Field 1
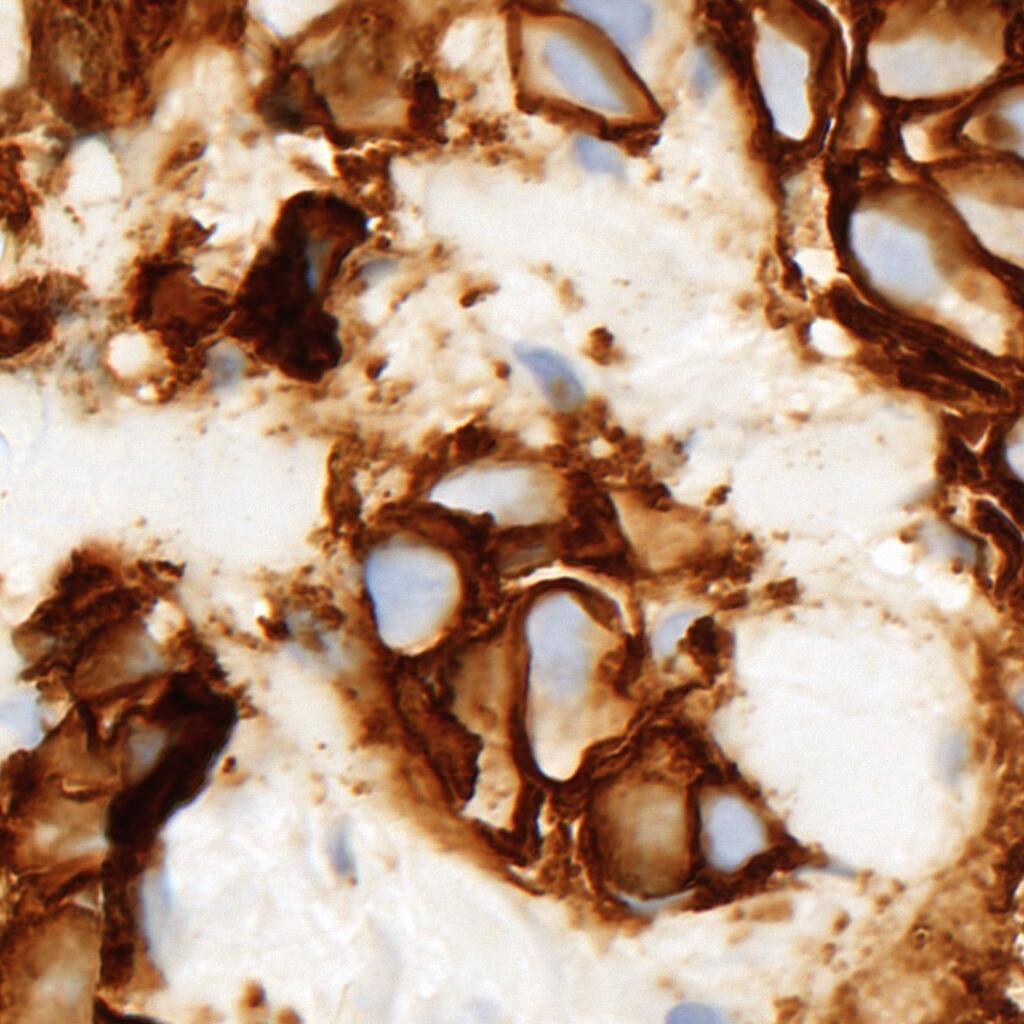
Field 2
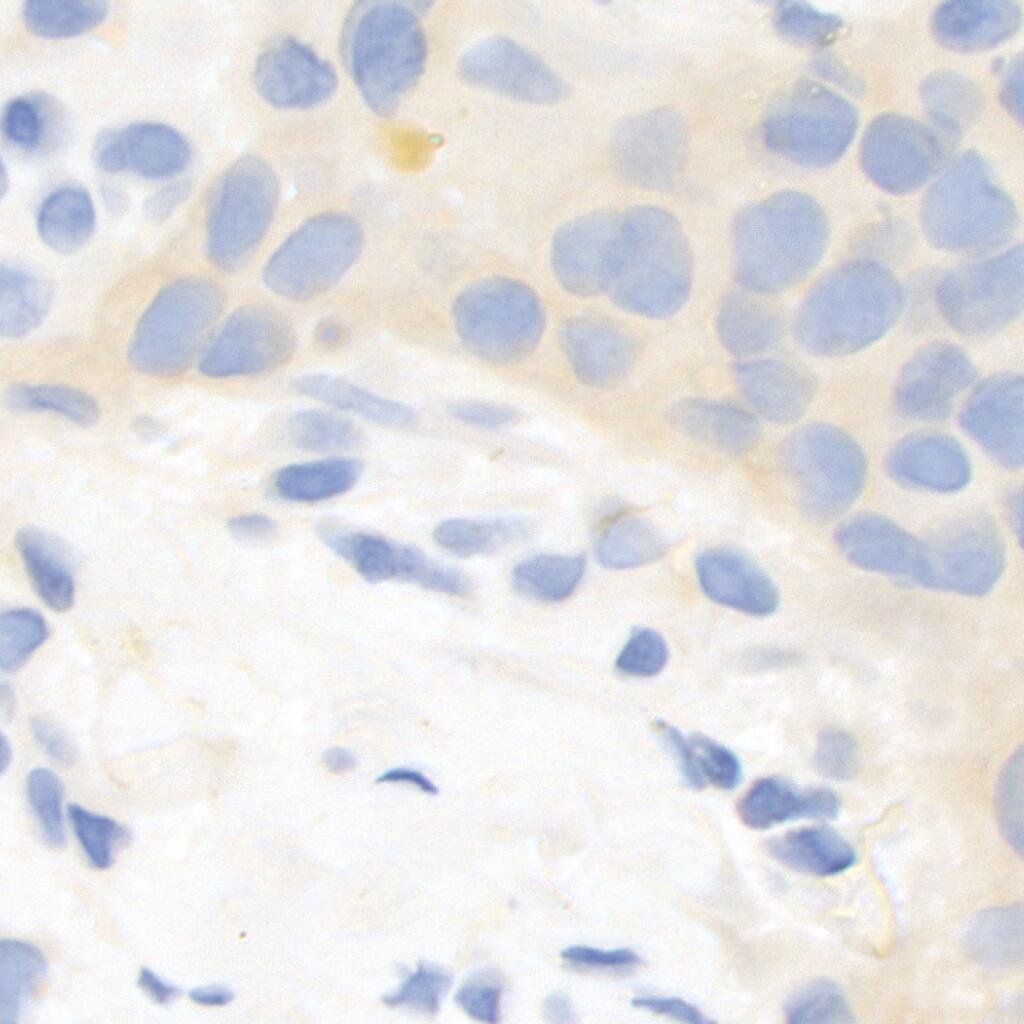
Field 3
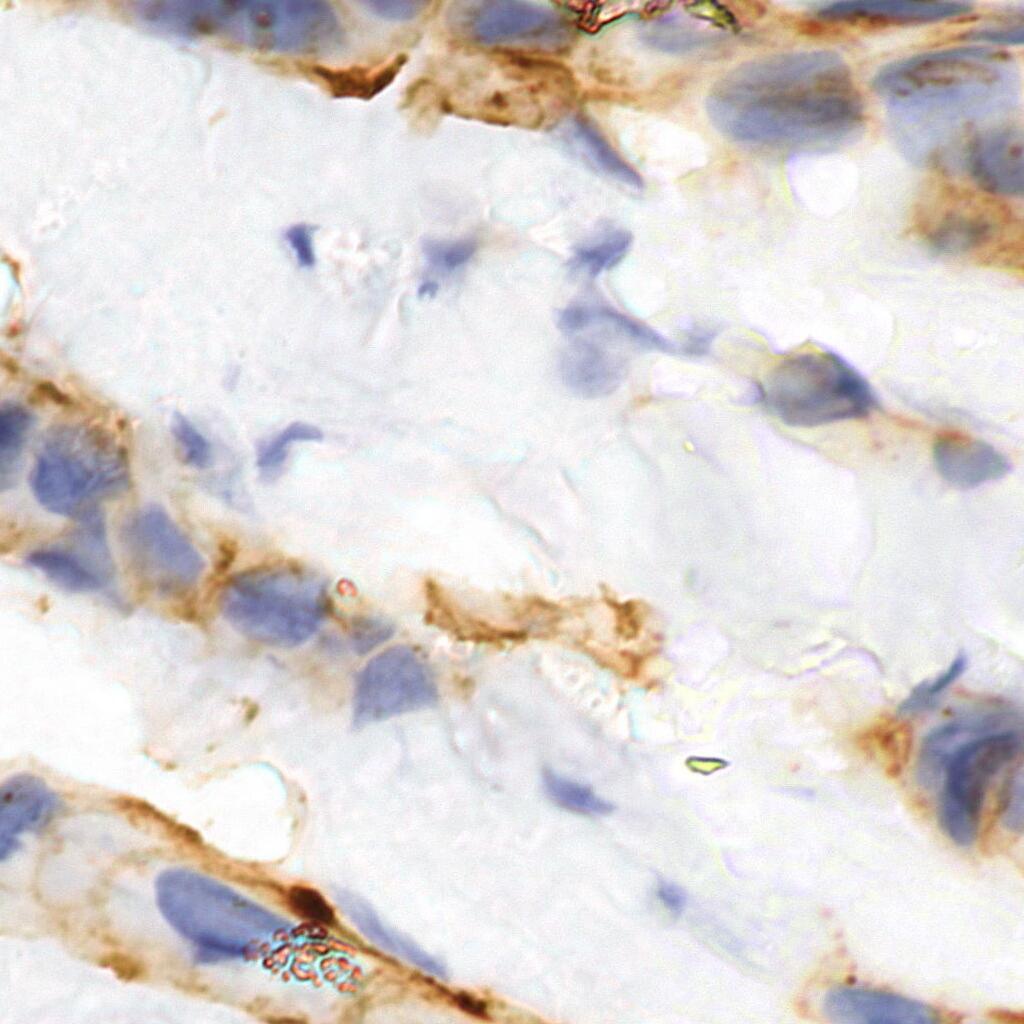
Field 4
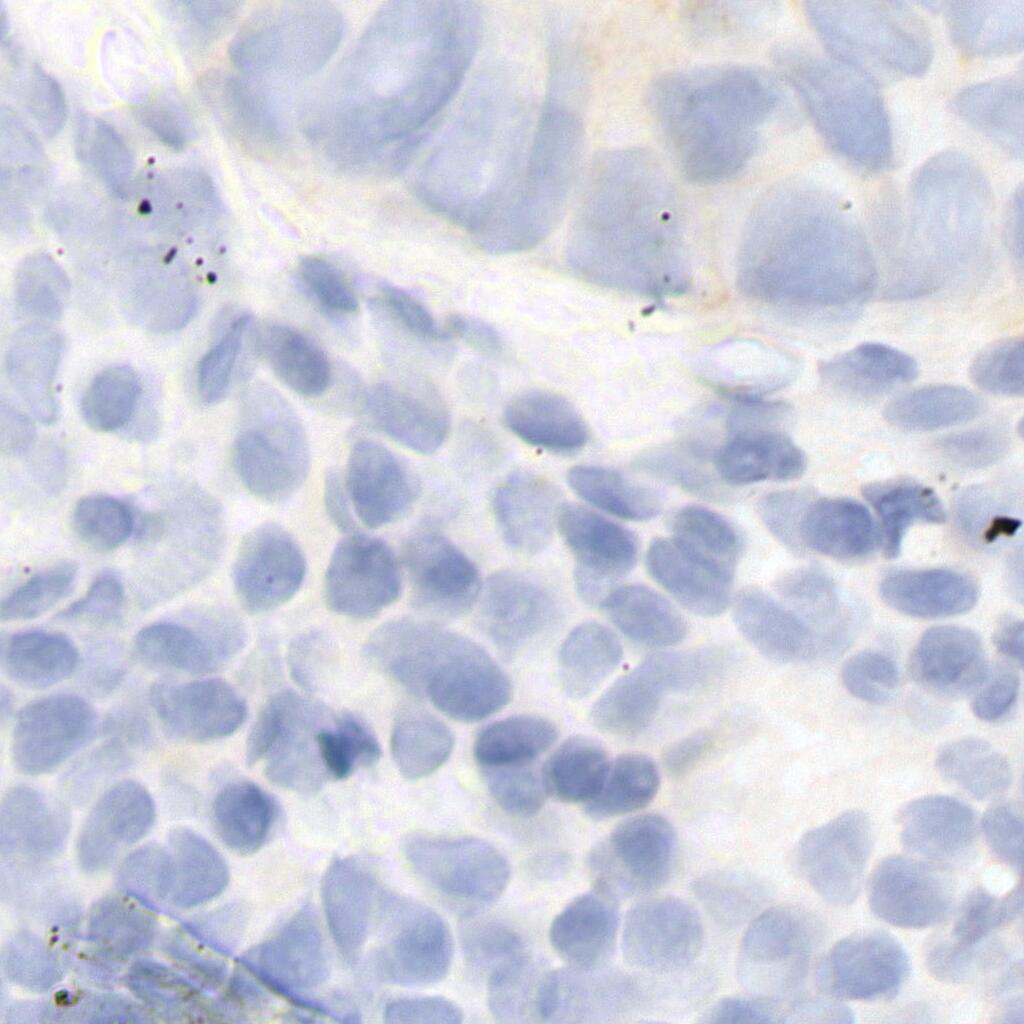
Breast carcinoma, HER2 immunostain.
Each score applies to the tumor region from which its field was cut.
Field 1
The region scores 3+, a score defined as strong, complete circumferential membrane staining in more than 10% of tumor cells. The result is positive.
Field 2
The region scores 0, which is negative.
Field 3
The region is negative for HER2 by immunohistochemistry (score 1+).
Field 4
HER2 score of the region: 0 (negative).